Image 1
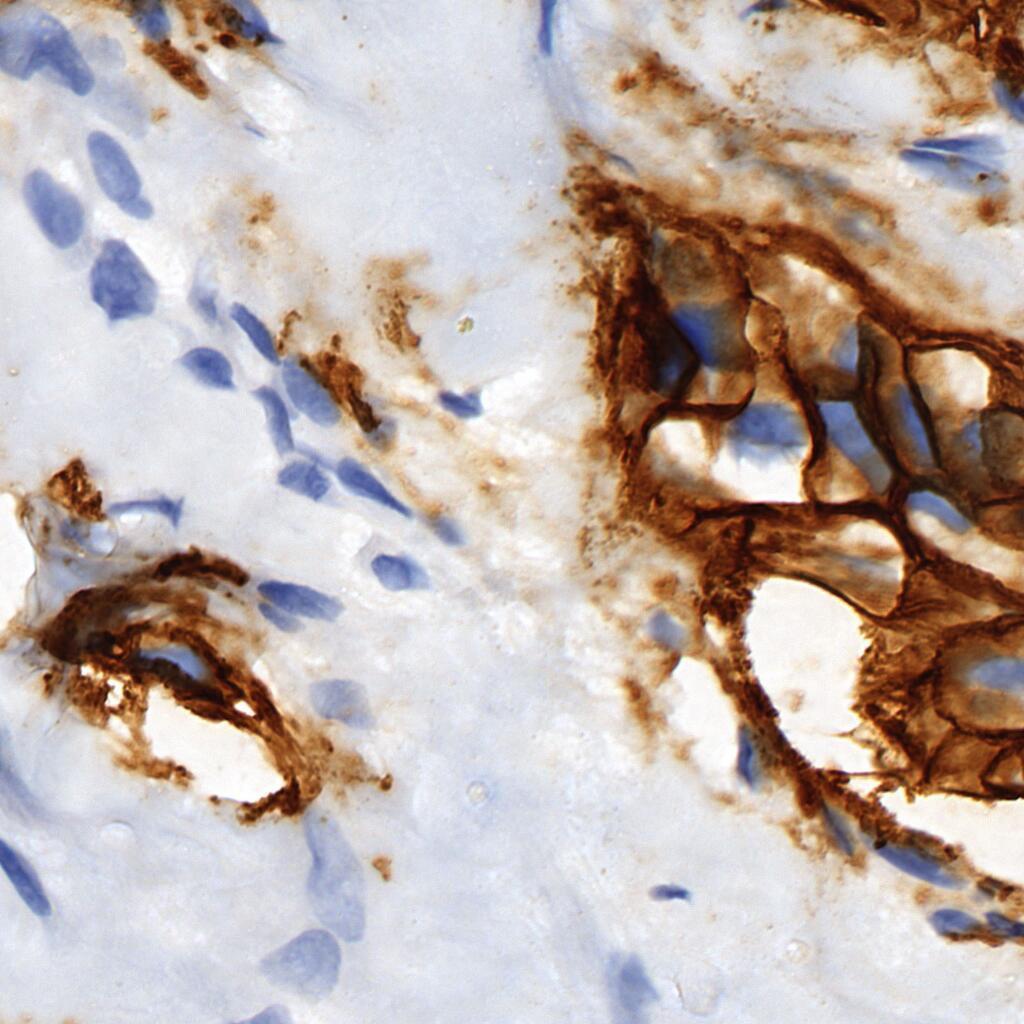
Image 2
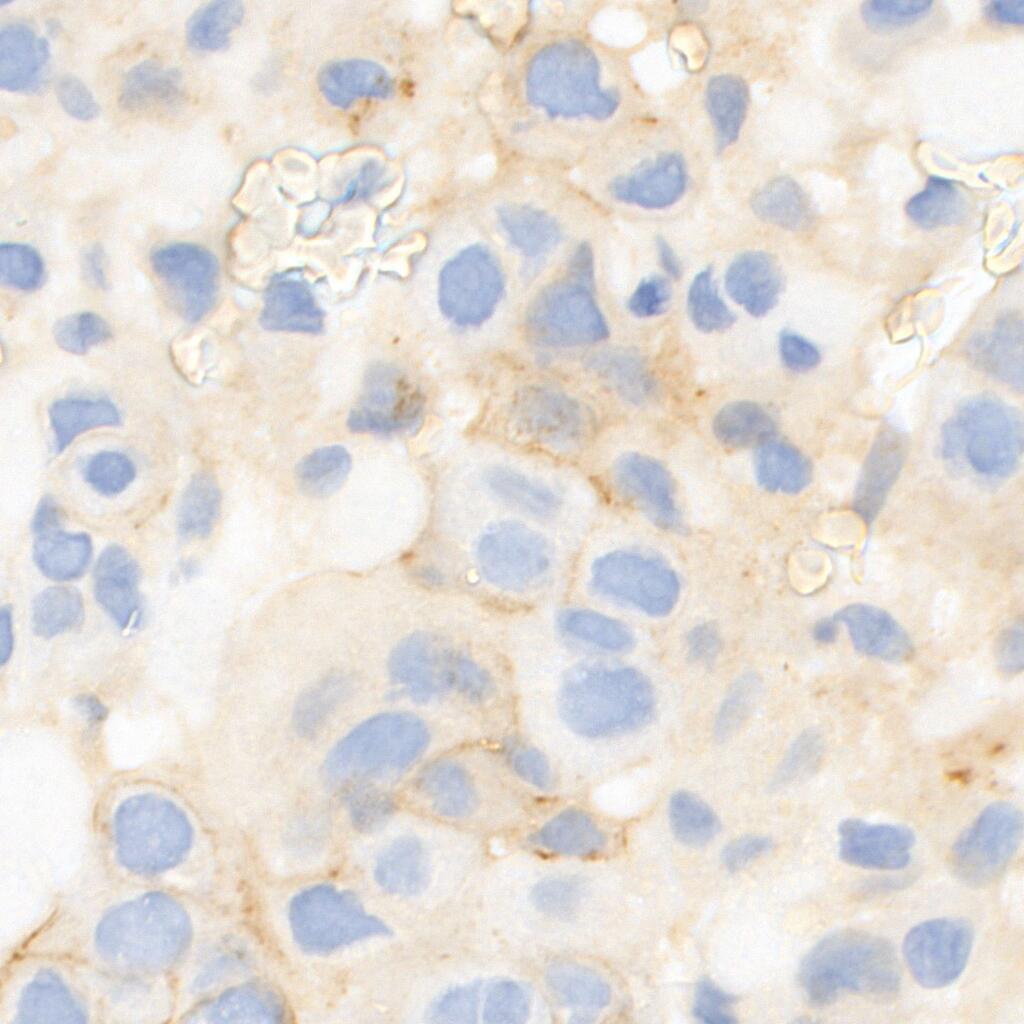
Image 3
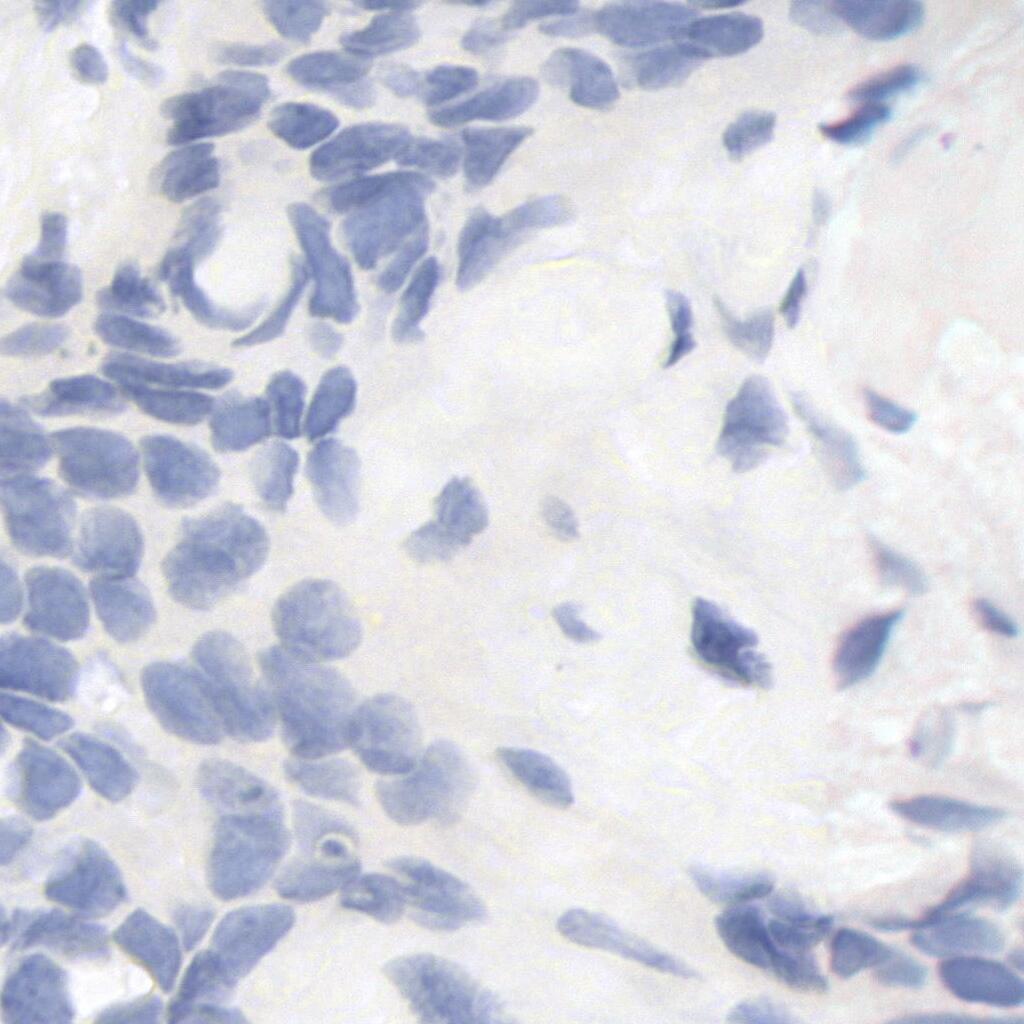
Breast carcinoma, HER2 immunostain.
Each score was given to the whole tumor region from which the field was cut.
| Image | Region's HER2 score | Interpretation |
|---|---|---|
| 1 | 3+ | positive |
| 2 | 1+ | negative |
| 3 | 0 | negative |